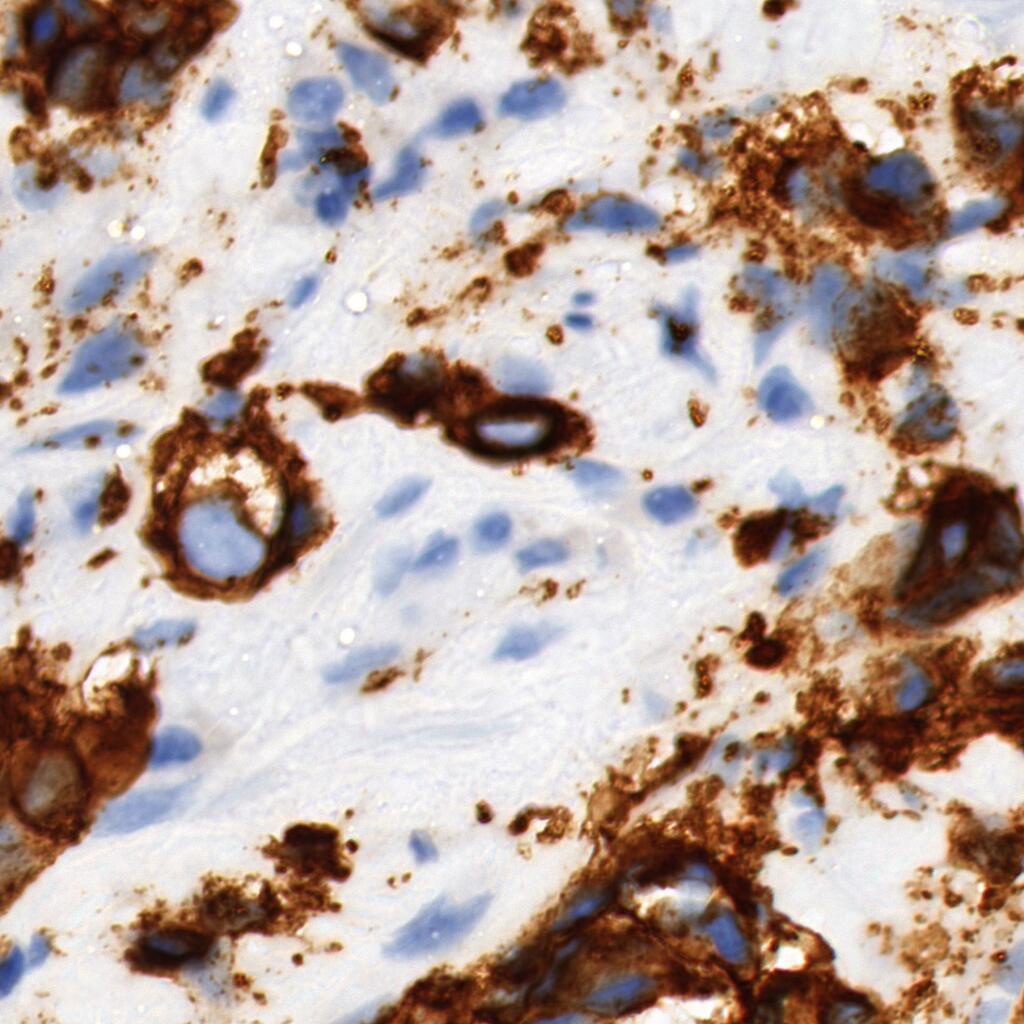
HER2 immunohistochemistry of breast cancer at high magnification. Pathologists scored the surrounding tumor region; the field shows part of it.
IHC score of the tumor region: 3+
Interpretation: positive